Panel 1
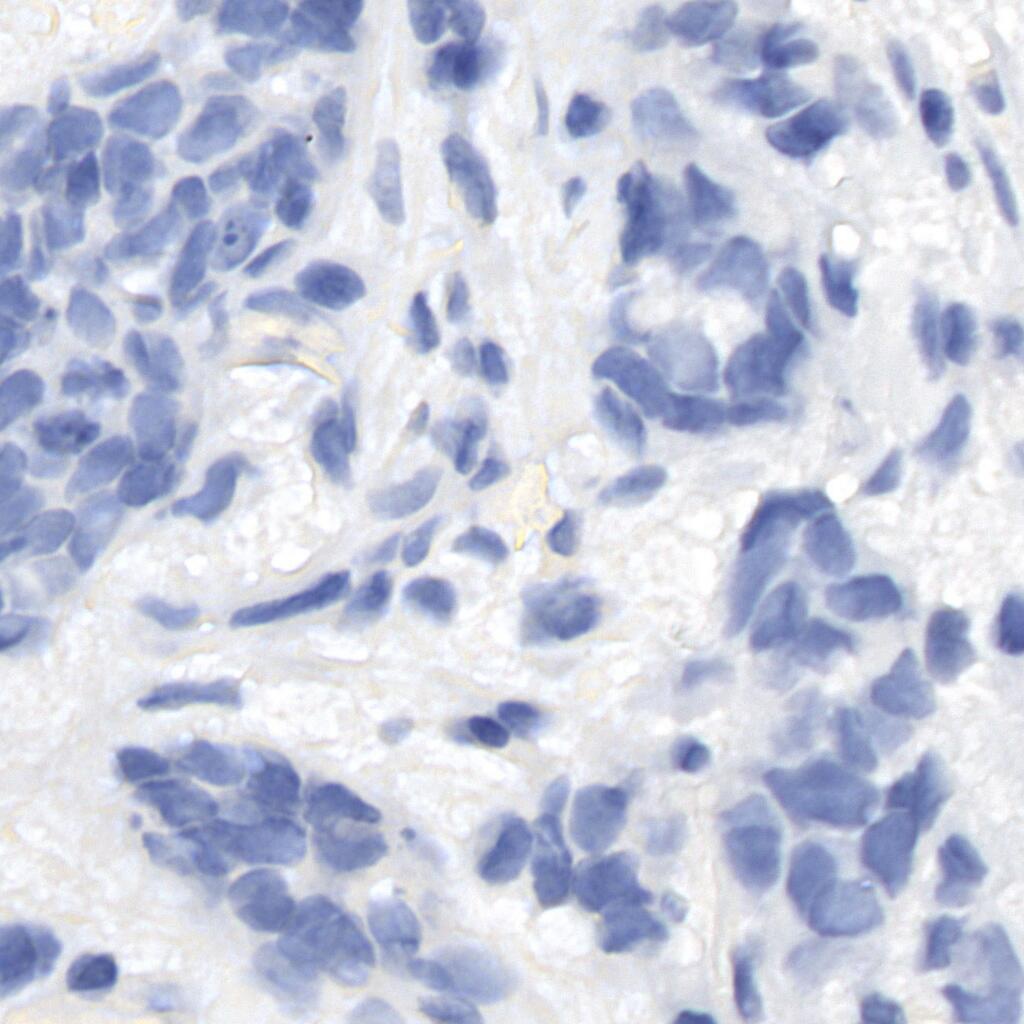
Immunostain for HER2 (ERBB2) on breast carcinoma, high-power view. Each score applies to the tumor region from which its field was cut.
The region is negative for HER2 by immunohistochemistry (score 0).
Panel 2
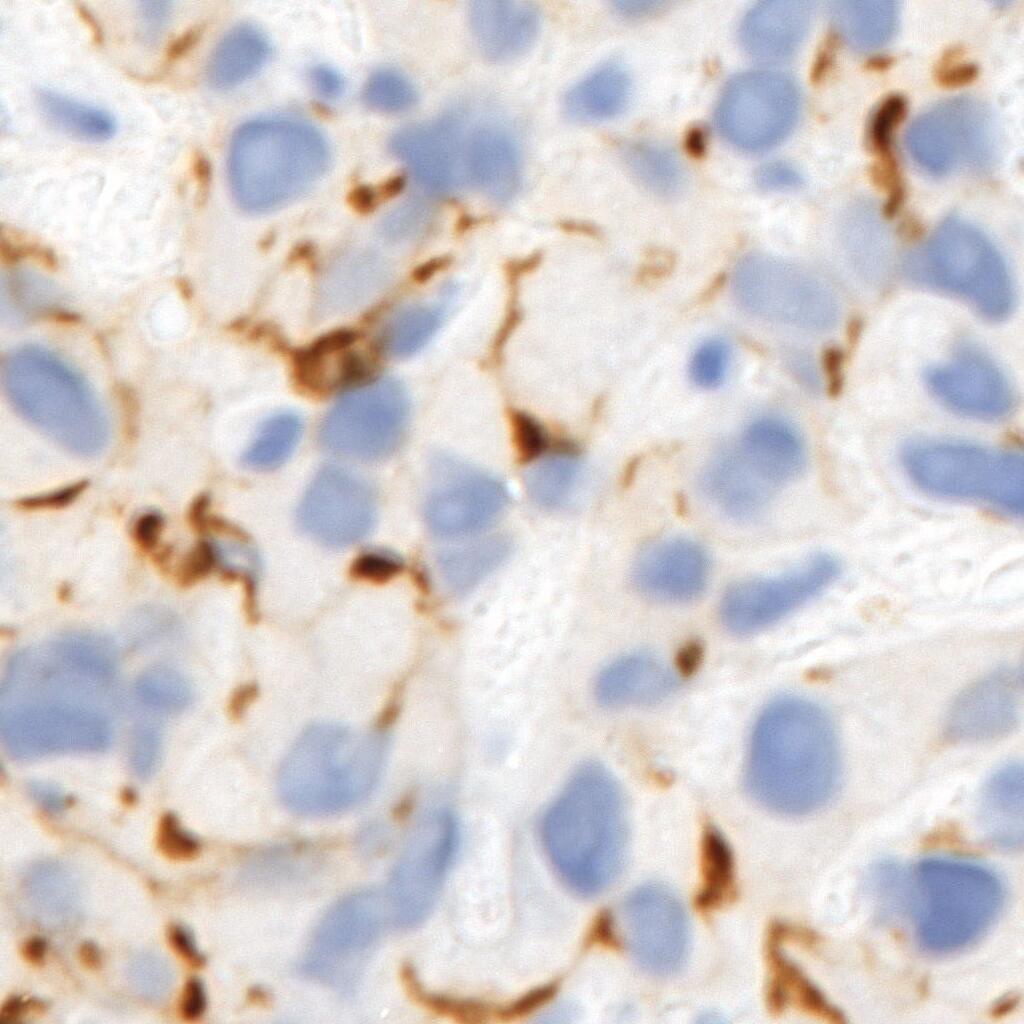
IHC score of the tumor region: 1+, negative.